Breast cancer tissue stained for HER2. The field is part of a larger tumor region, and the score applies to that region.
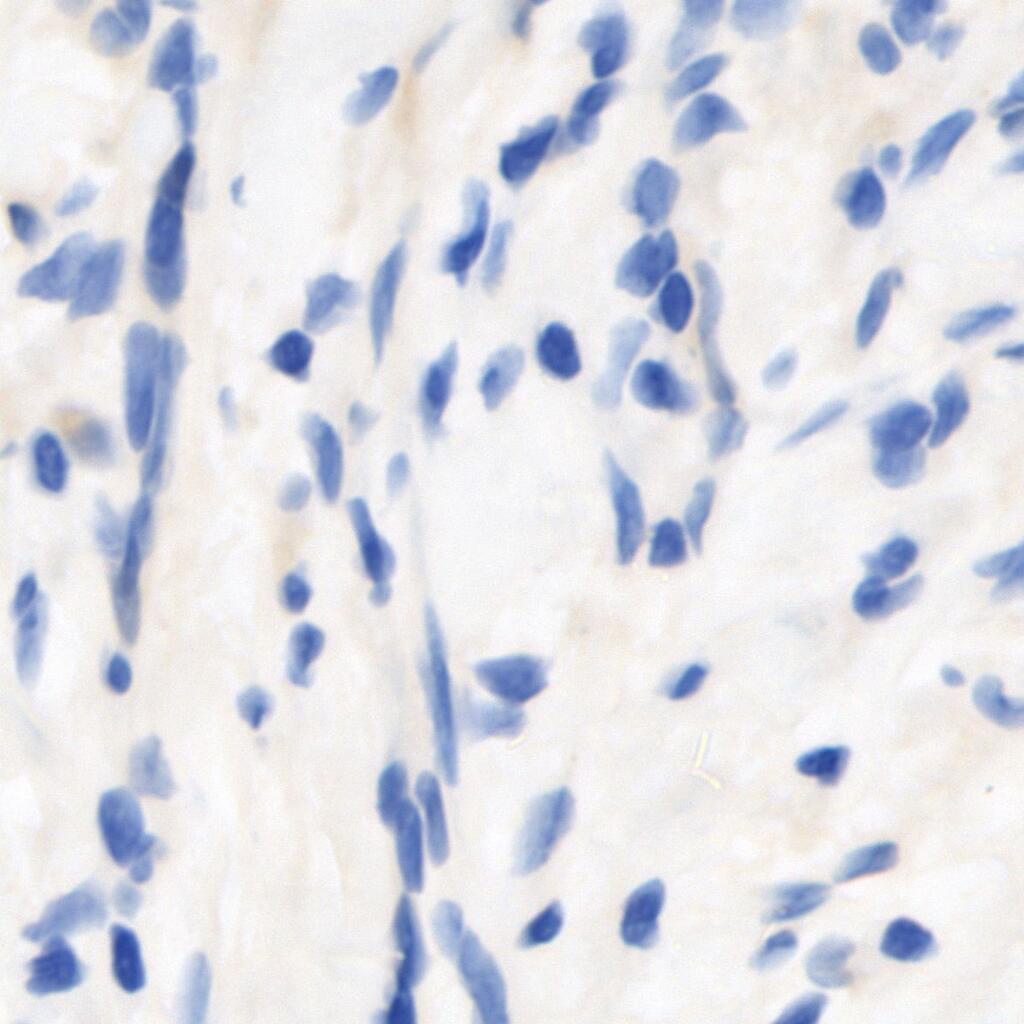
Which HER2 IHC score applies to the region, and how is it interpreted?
Region's HER2 IHC score: 0 (negative).